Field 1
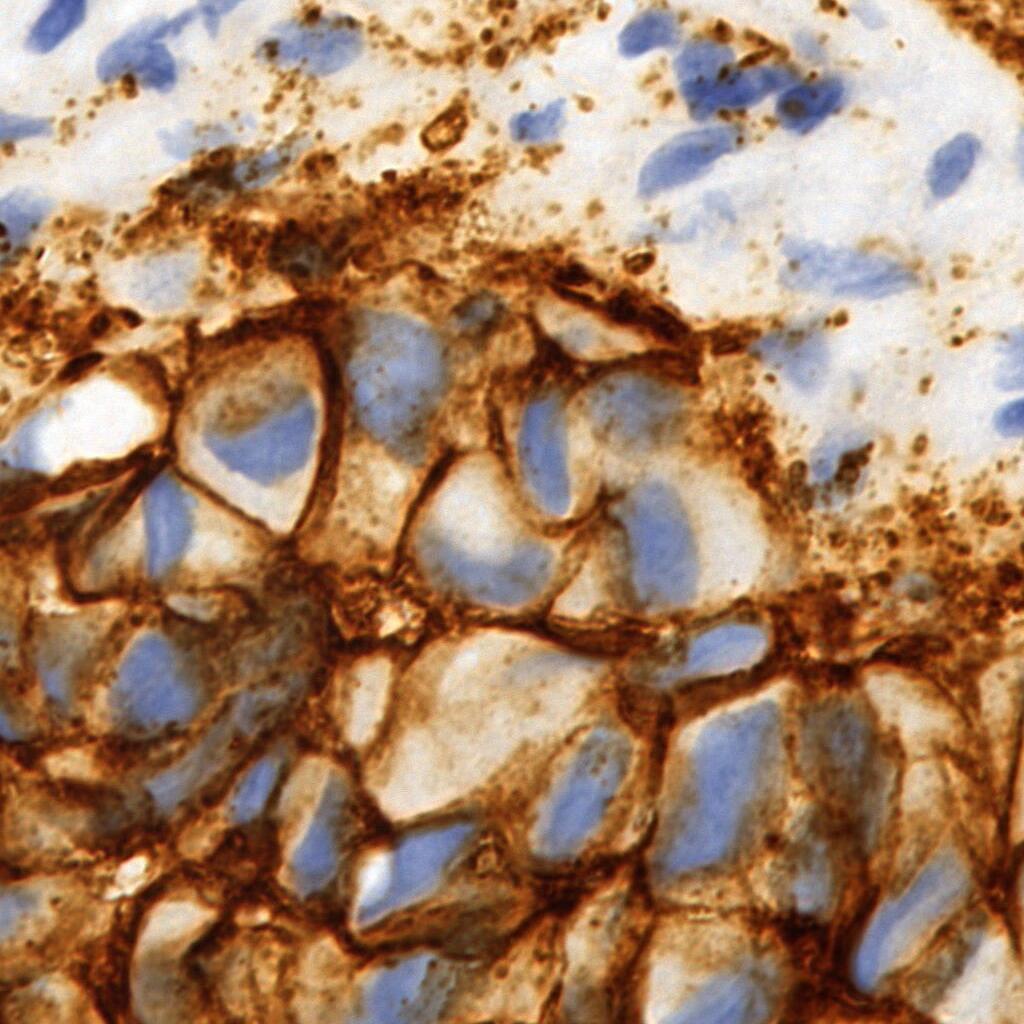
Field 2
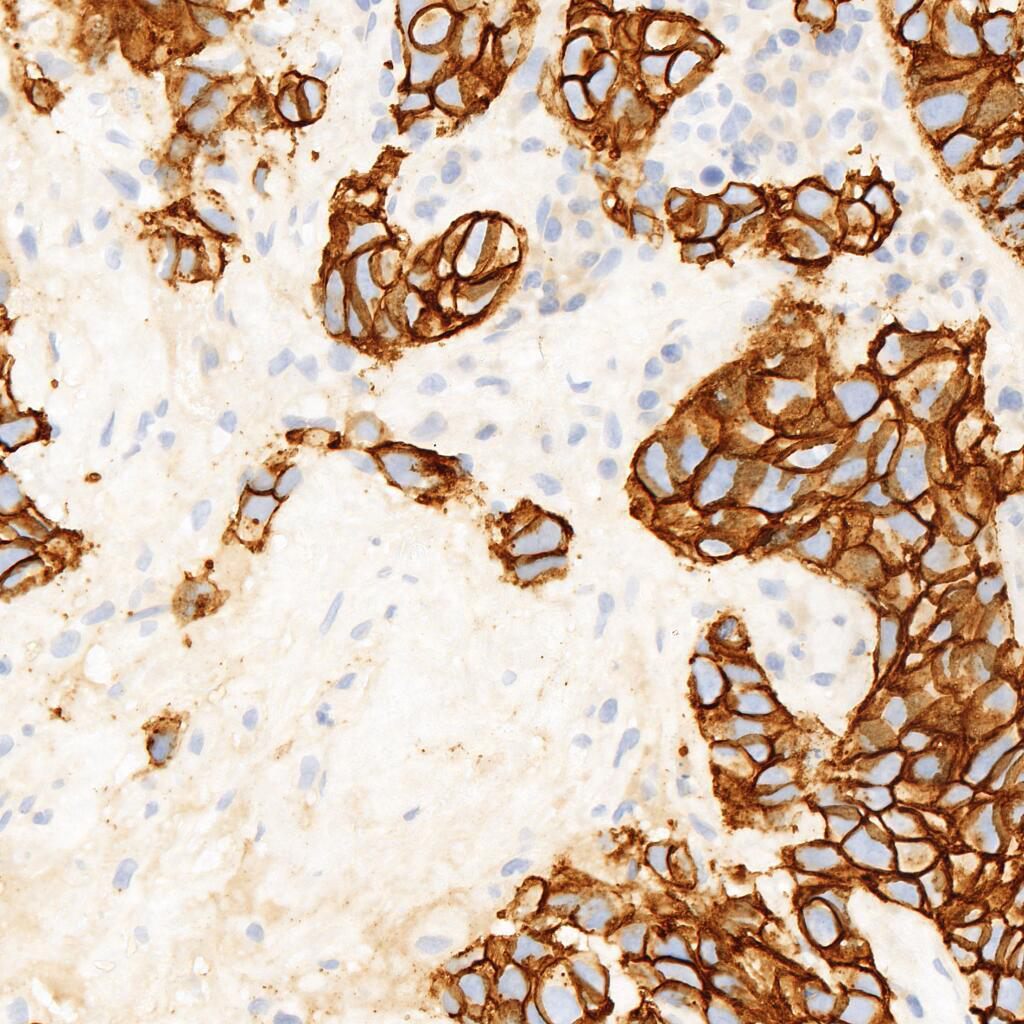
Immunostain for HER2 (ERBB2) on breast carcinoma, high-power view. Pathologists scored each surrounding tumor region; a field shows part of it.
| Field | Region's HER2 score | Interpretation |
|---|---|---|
| 1 | 3+ | positive |
| 2 | 3+ | positive |